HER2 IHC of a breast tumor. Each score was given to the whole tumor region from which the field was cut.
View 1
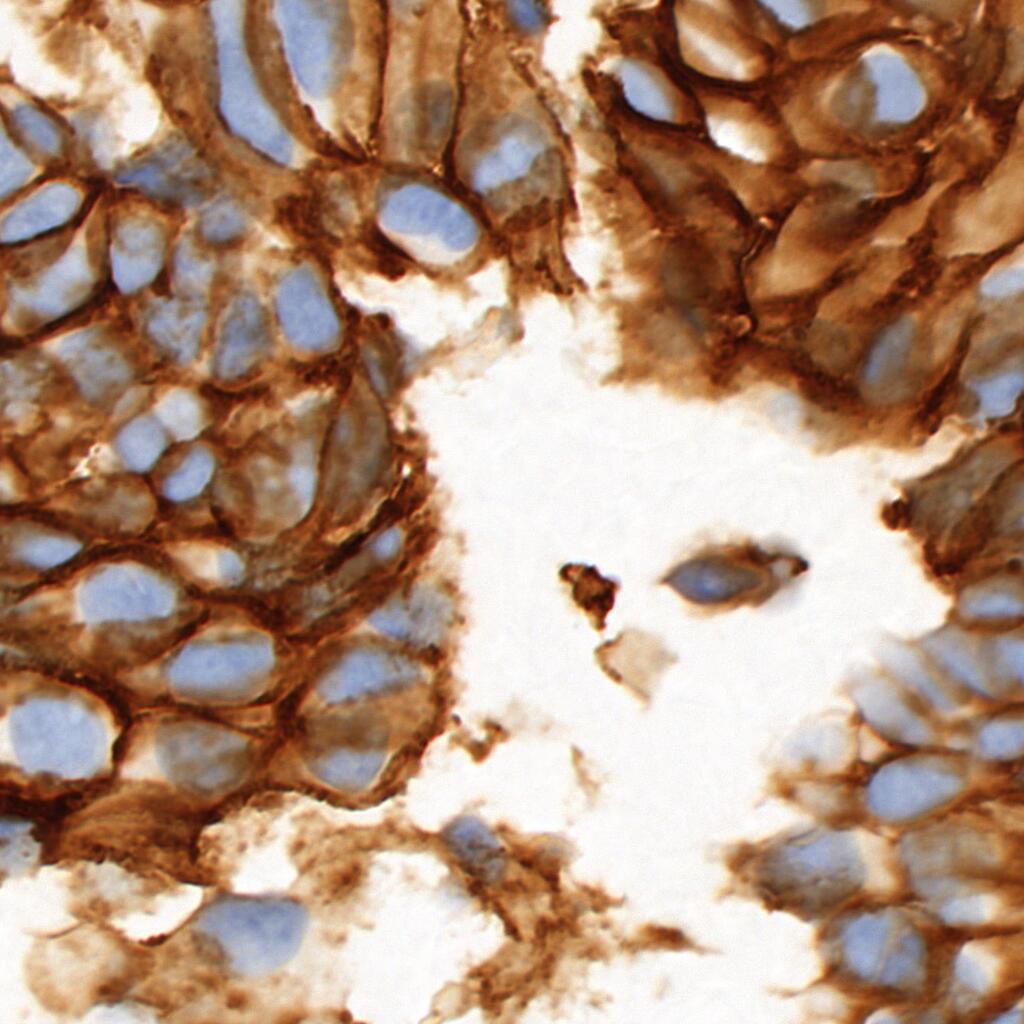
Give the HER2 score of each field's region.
IHC score of the tumor region: 3+, positive. One field does not decide a patient's score, which is read over all tumor cells in the specimen.
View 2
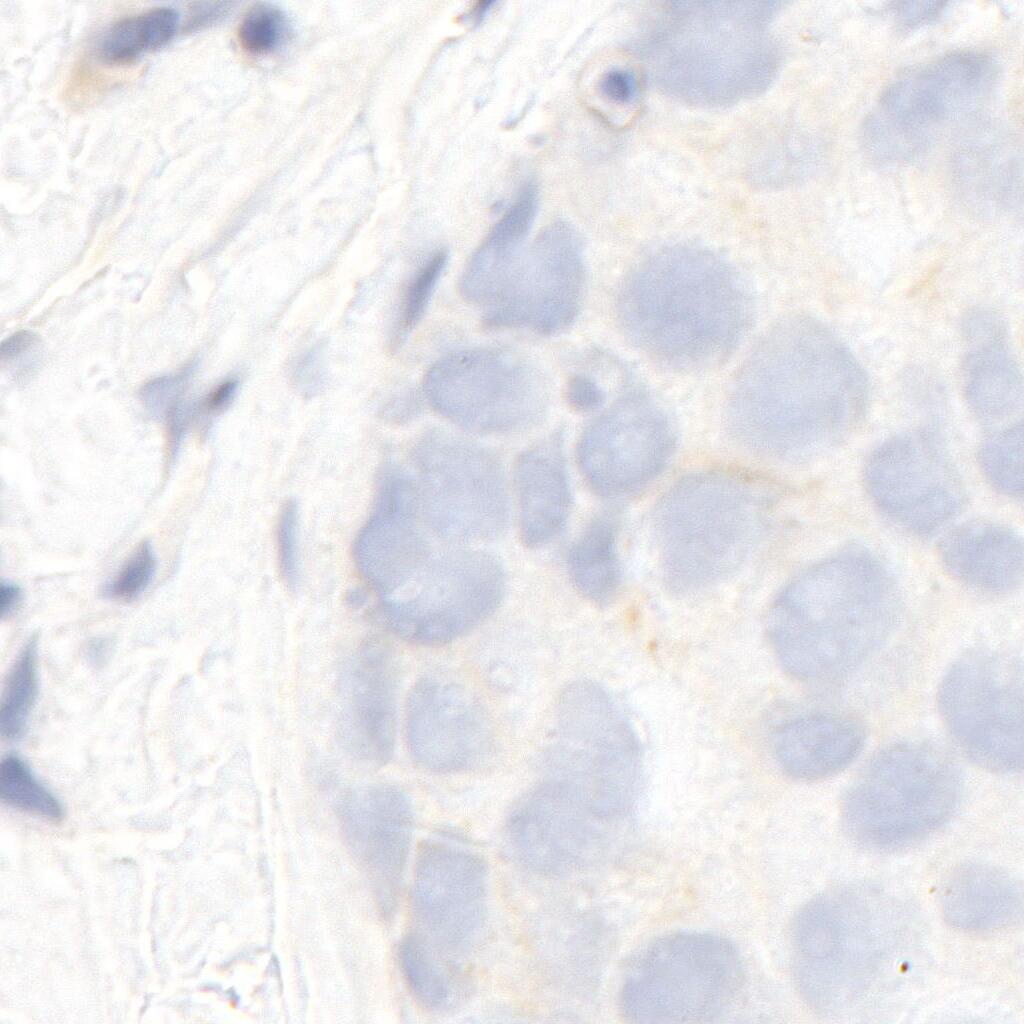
The region scores 0, which is negative.